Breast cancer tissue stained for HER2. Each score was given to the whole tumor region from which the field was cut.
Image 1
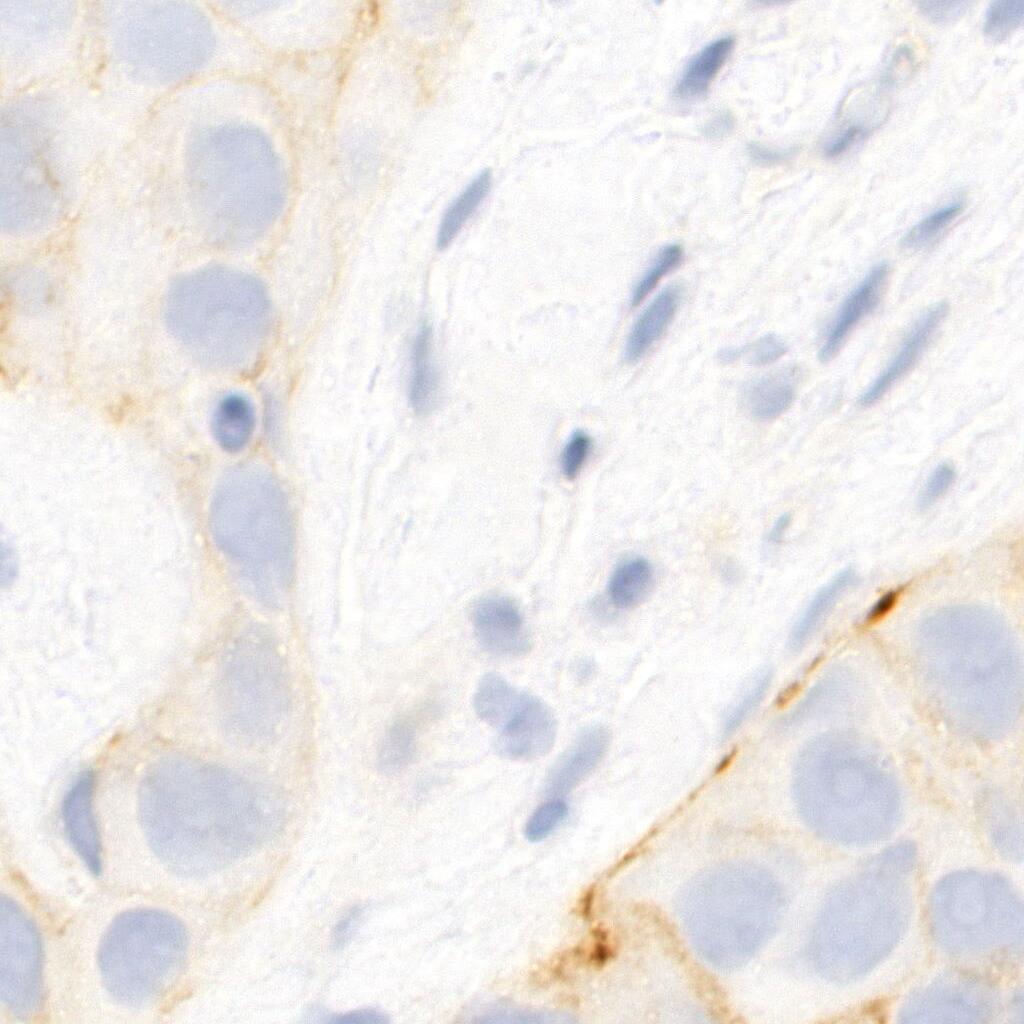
{"region_her2_ihc_score": "1+", "interpretation": "negative"}
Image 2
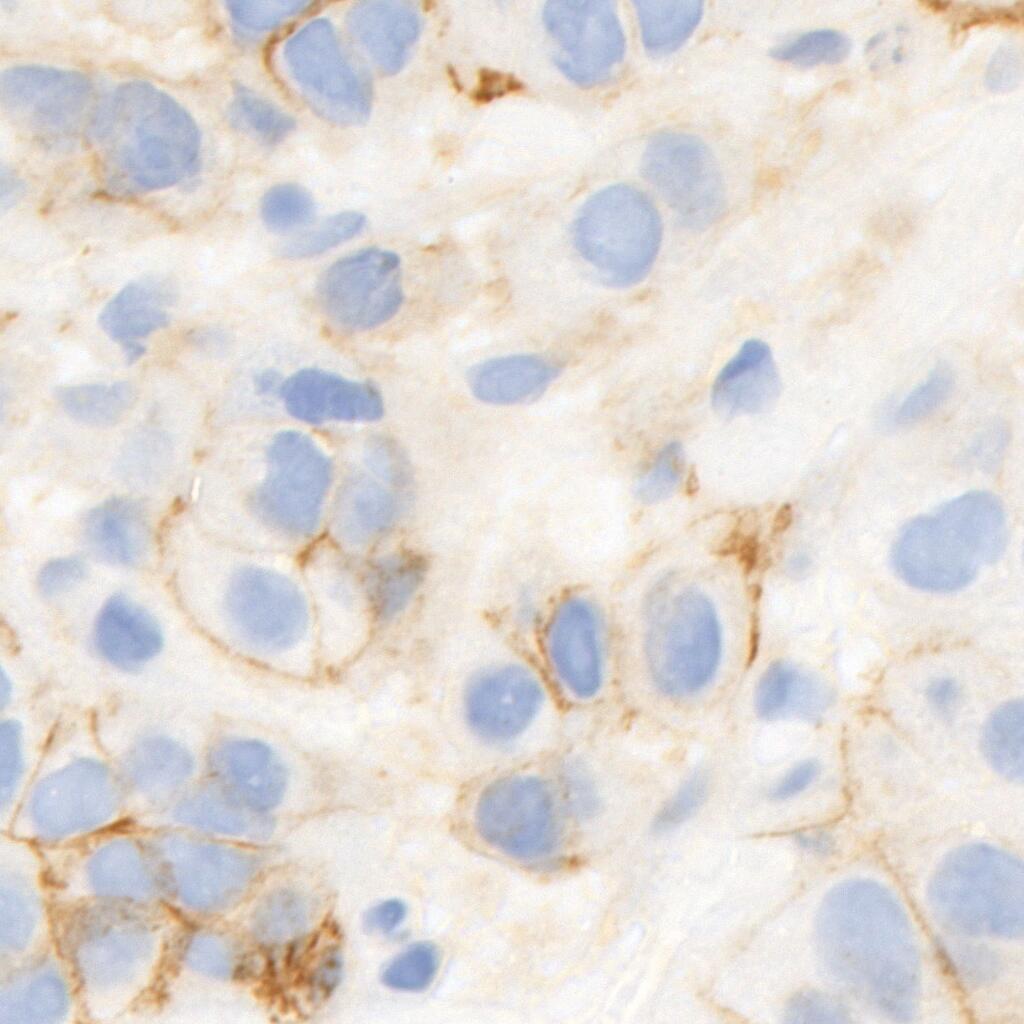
{"region_her2_score": "1+", "interpretation": "negative"}